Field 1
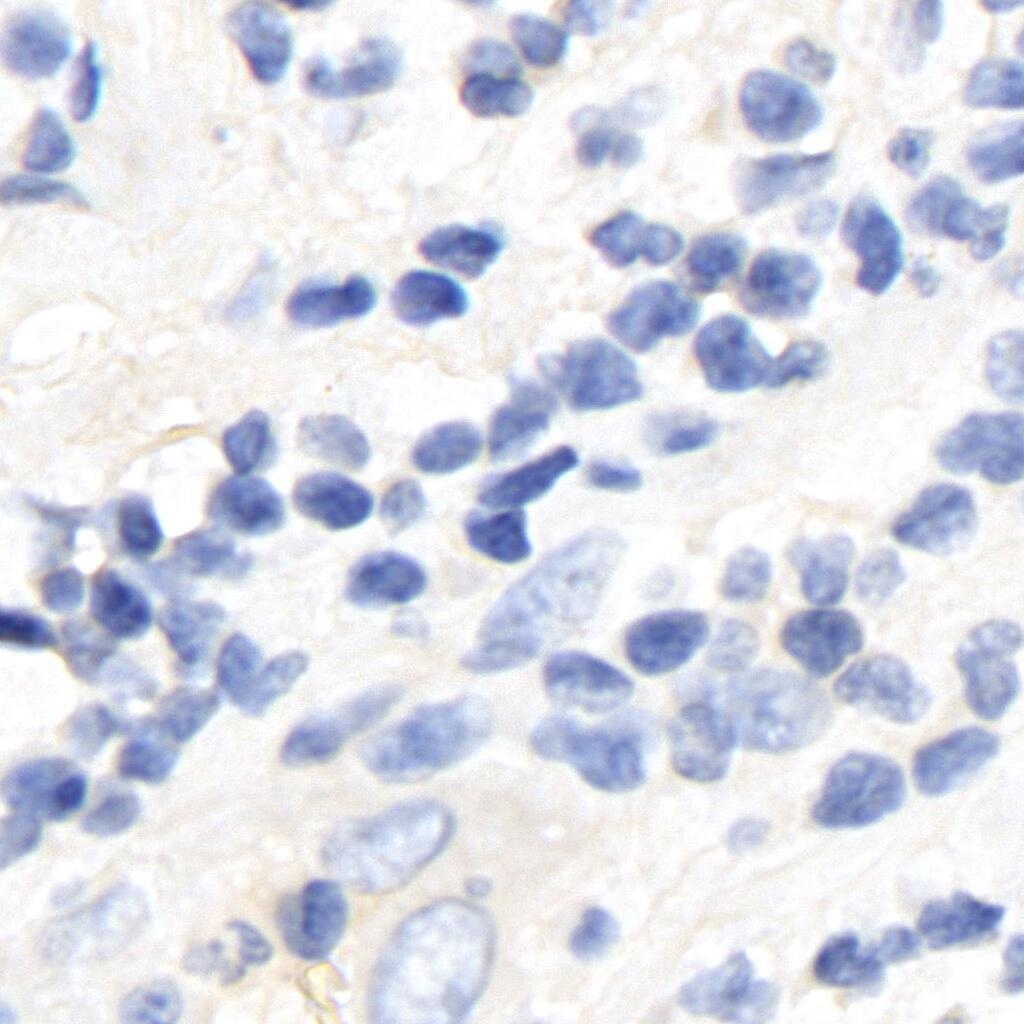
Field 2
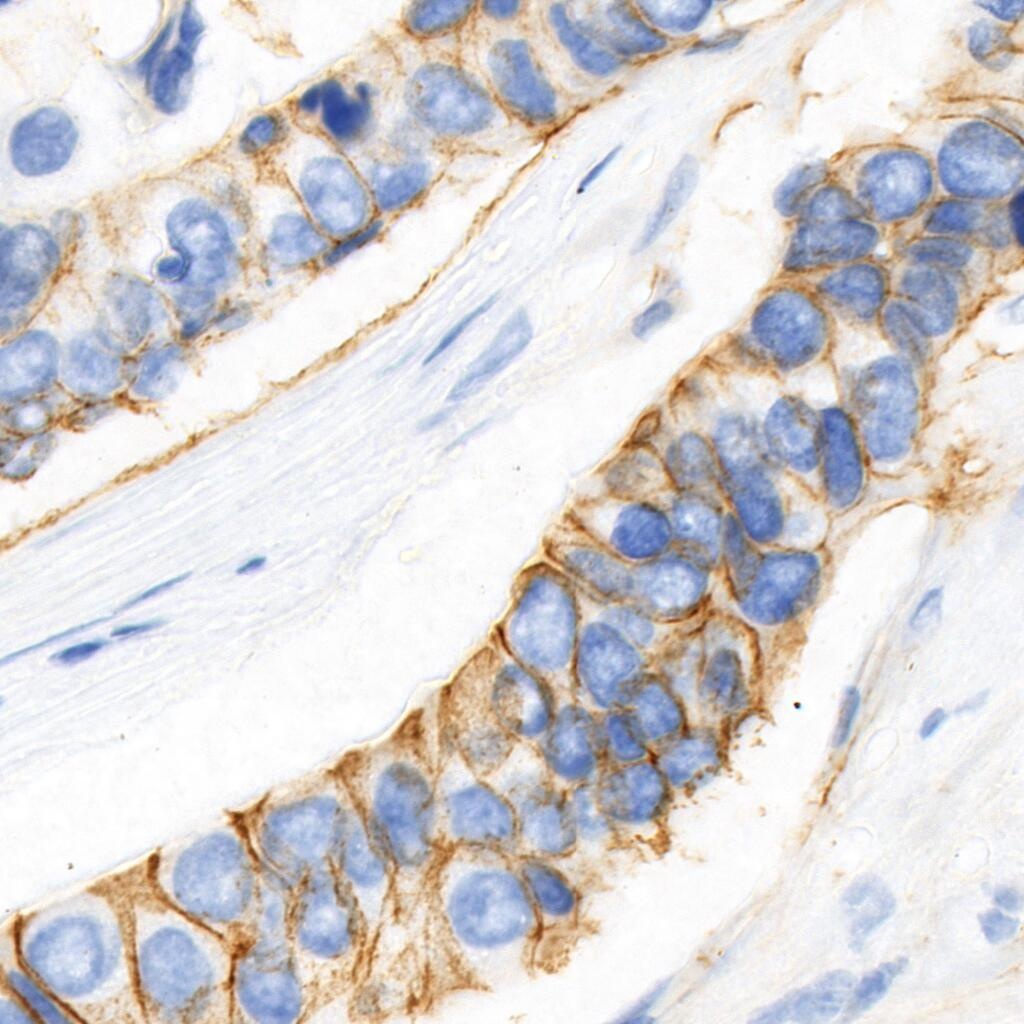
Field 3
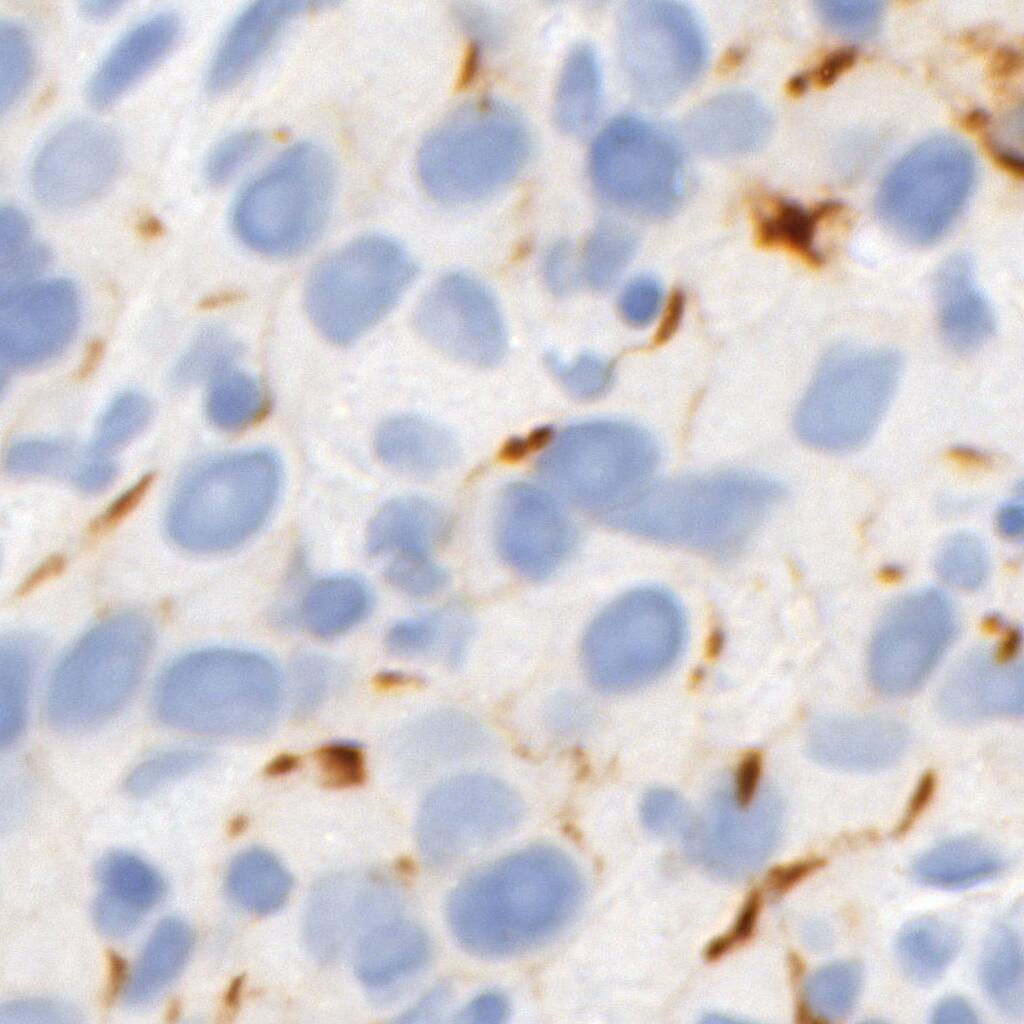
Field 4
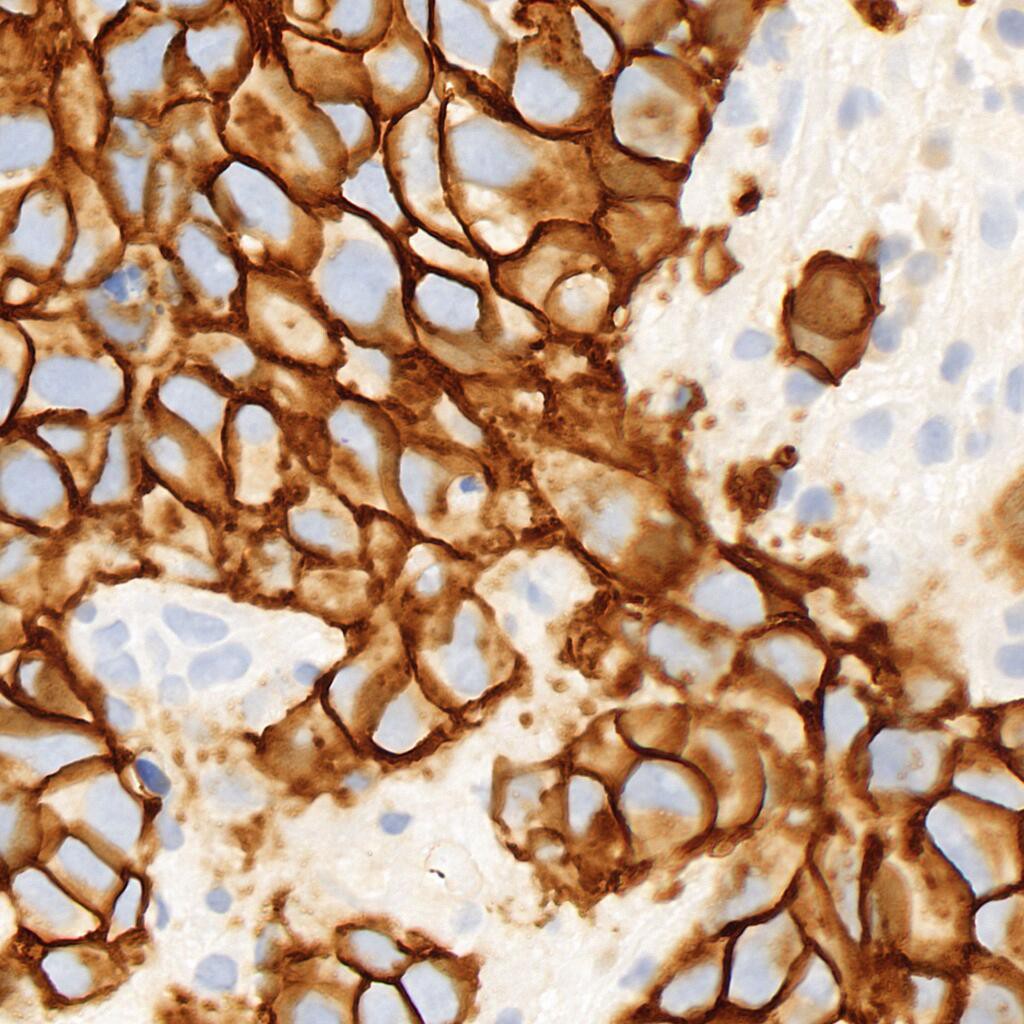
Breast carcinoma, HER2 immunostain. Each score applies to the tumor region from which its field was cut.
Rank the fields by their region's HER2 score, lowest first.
Field 1 (0), Field 3 (1+), Field 2 (2+), Field 4 (3+).
Field 1: negative.
Field 2: equivocal.
Field 3: negative.
Field 4: positive.